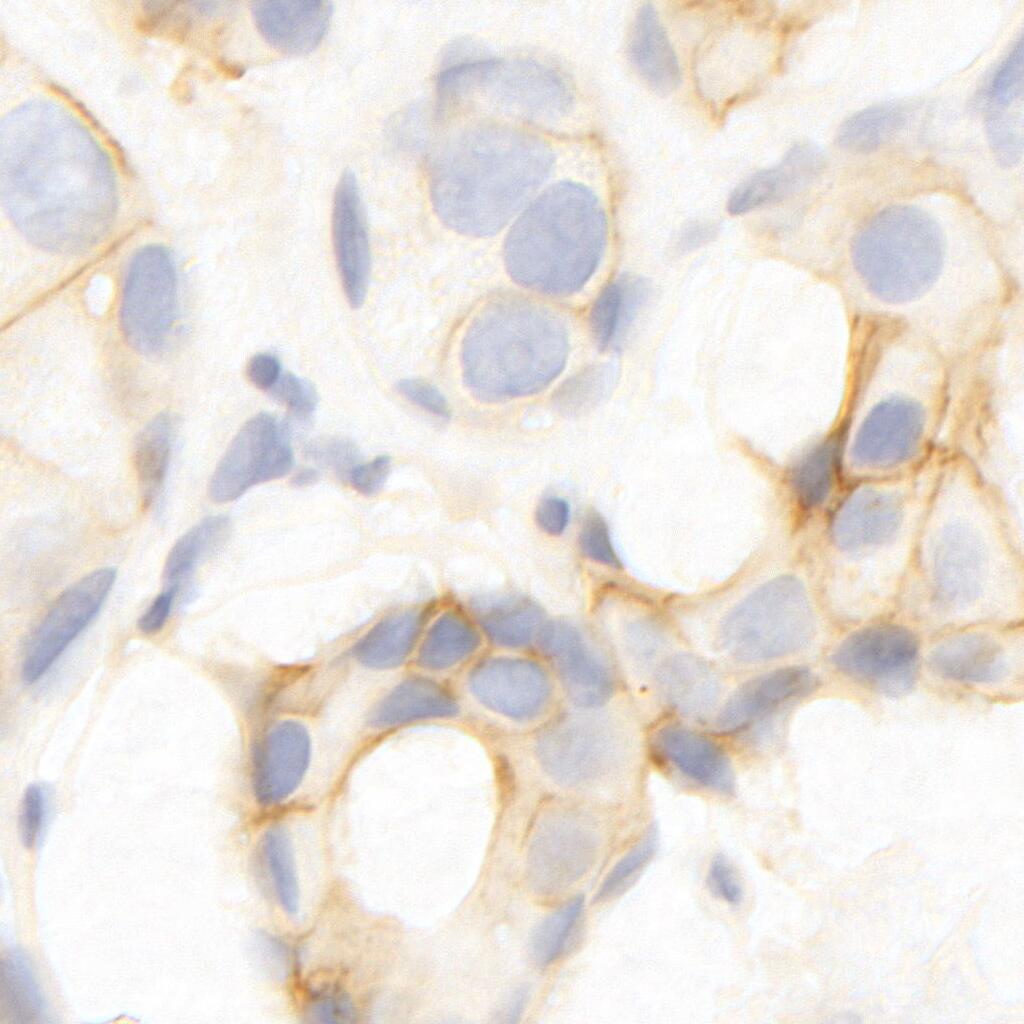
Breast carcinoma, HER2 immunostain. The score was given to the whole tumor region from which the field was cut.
IHC score of the tumor region: 1+
Interpretation: negative